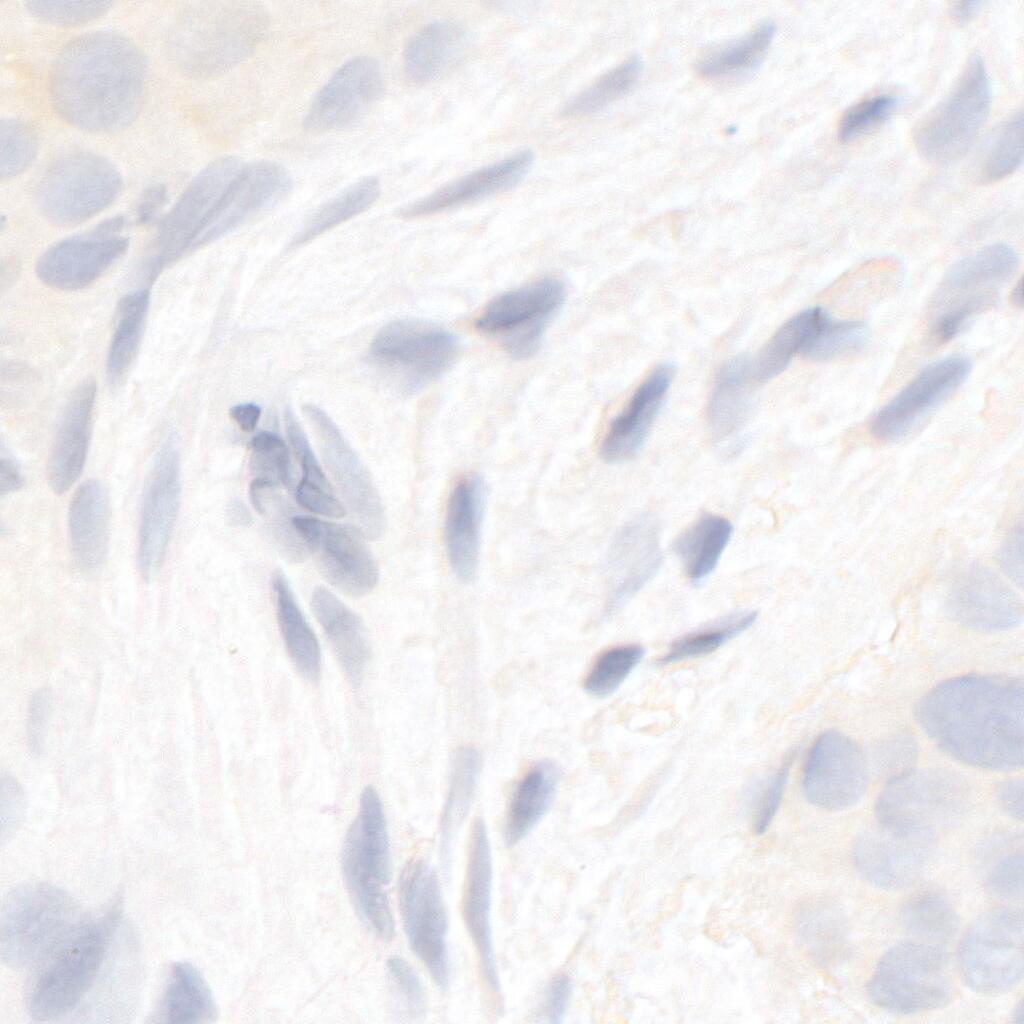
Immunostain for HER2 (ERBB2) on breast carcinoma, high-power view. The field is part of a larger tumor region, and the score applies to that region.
HER2 score of the region: 0
Interpretation: negative